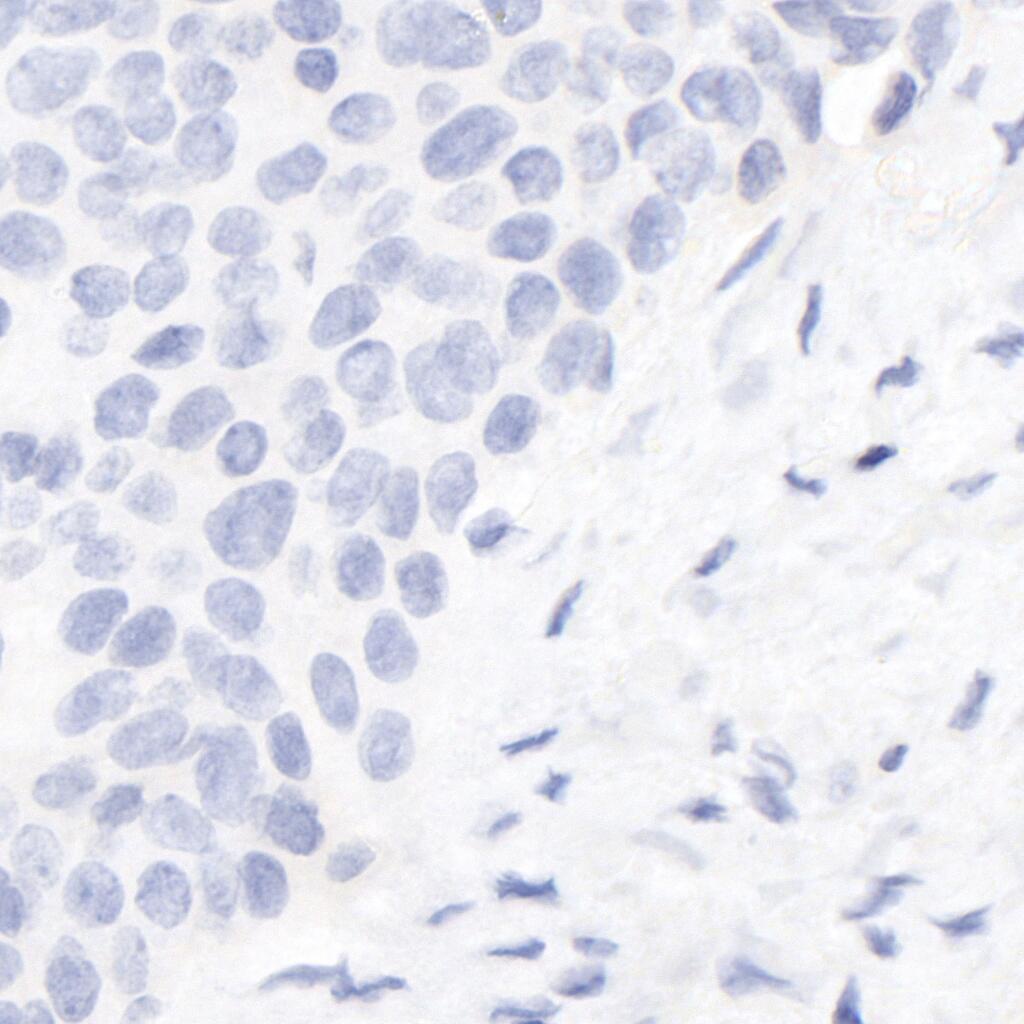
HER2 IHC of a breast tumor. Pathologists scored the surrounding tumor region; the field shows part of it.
HER2 score of the region: 0
Interpretation: negative